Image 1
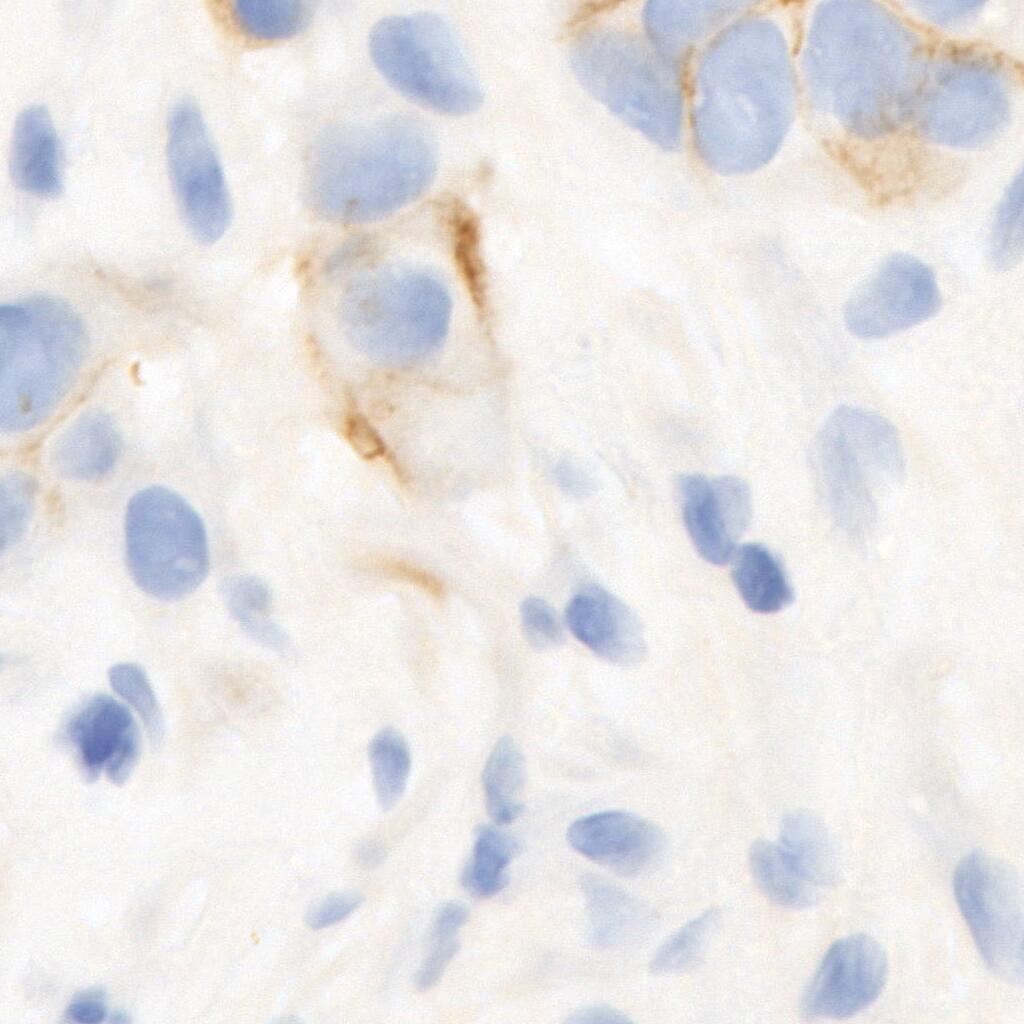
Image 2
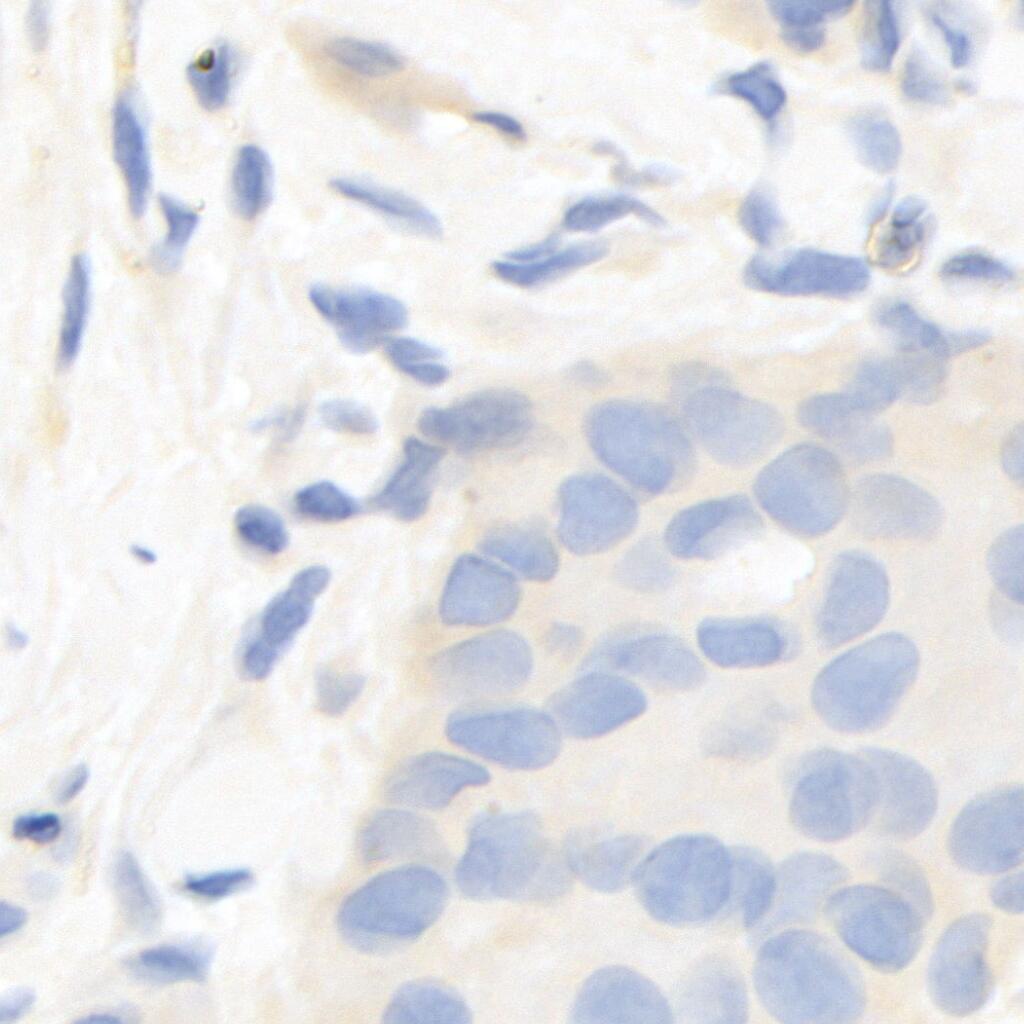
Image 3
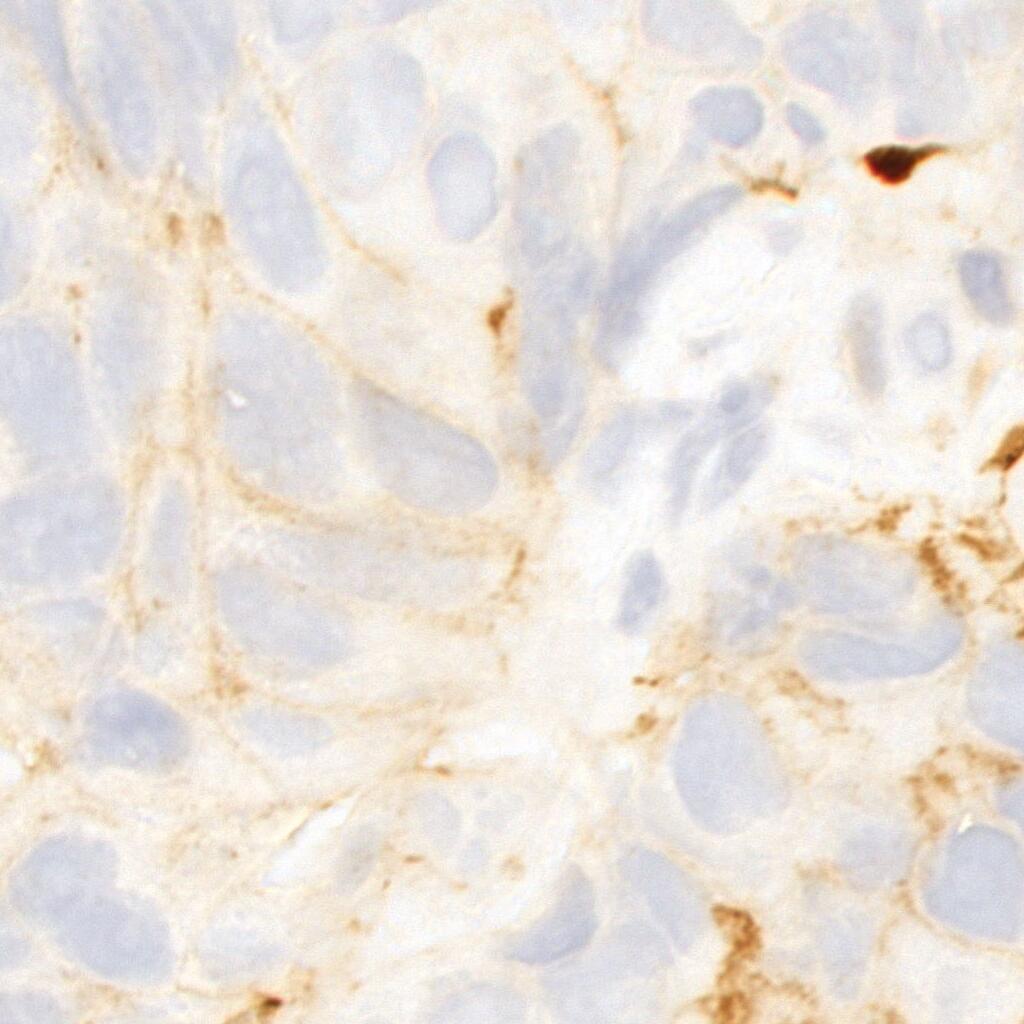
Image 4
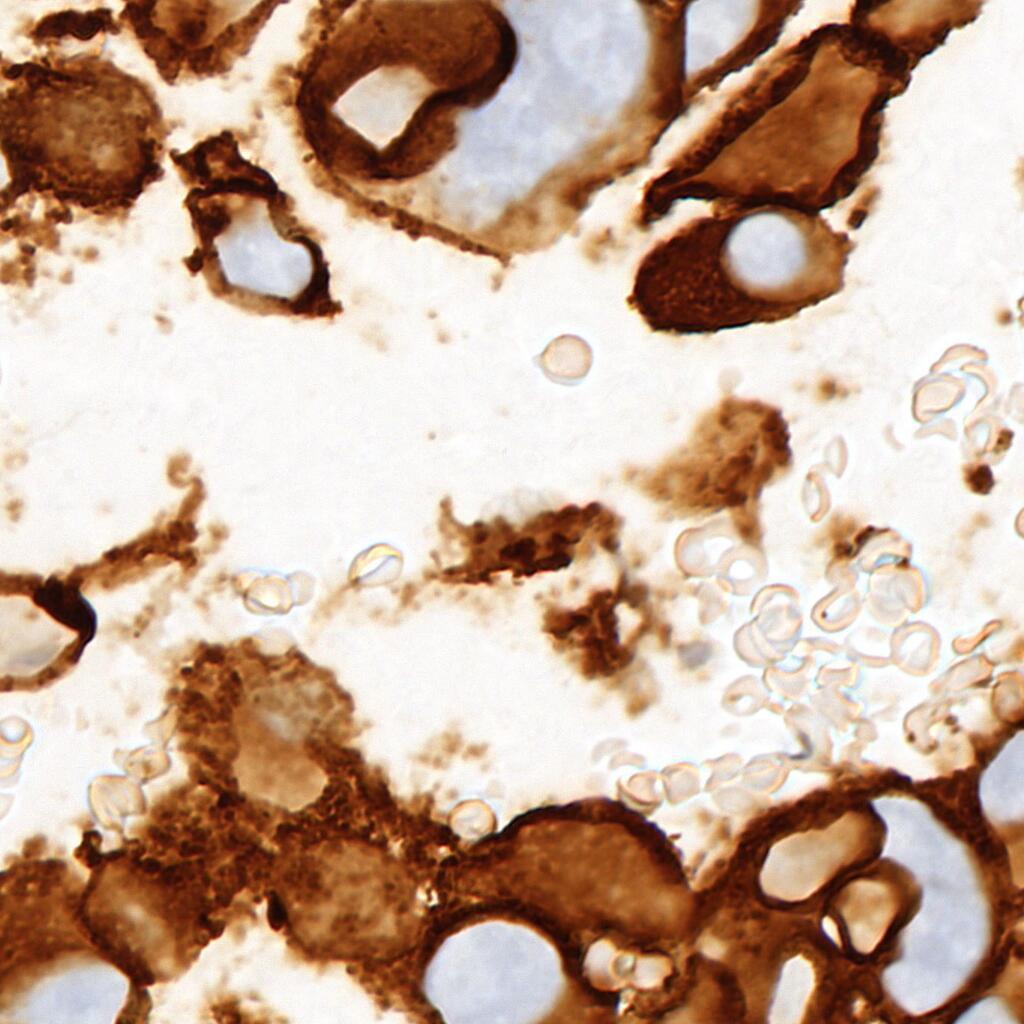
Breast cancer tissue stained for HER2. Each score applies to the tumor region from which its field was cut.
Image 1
{"region_her2_score": "1+", "interpretation": "negative"}
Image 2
{"region_her2_score": "0", "interpretation": "negative"}
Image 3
{"region_her2_ihc_score": "1+", "interpretation": "negative"}
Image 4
{"region_her2_ihc_score": "3+", "interpretation": "positive"}